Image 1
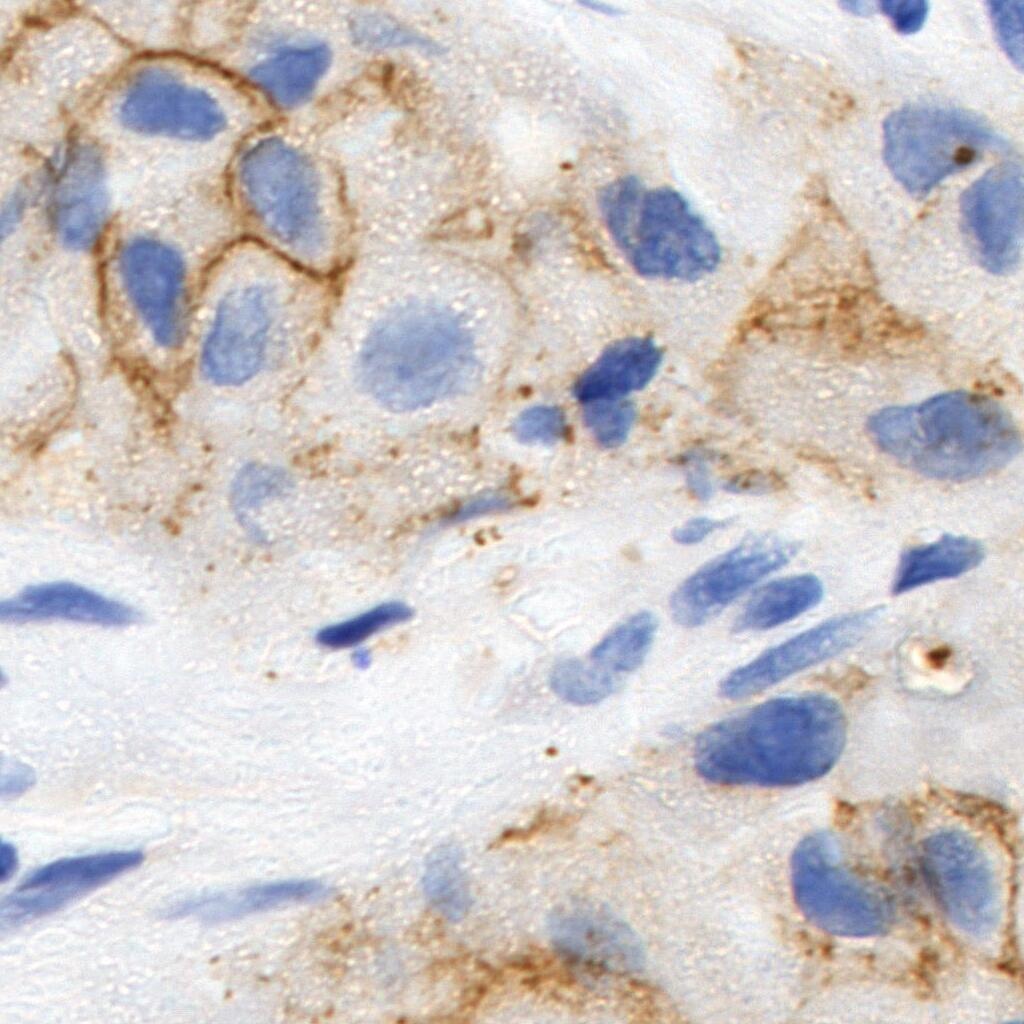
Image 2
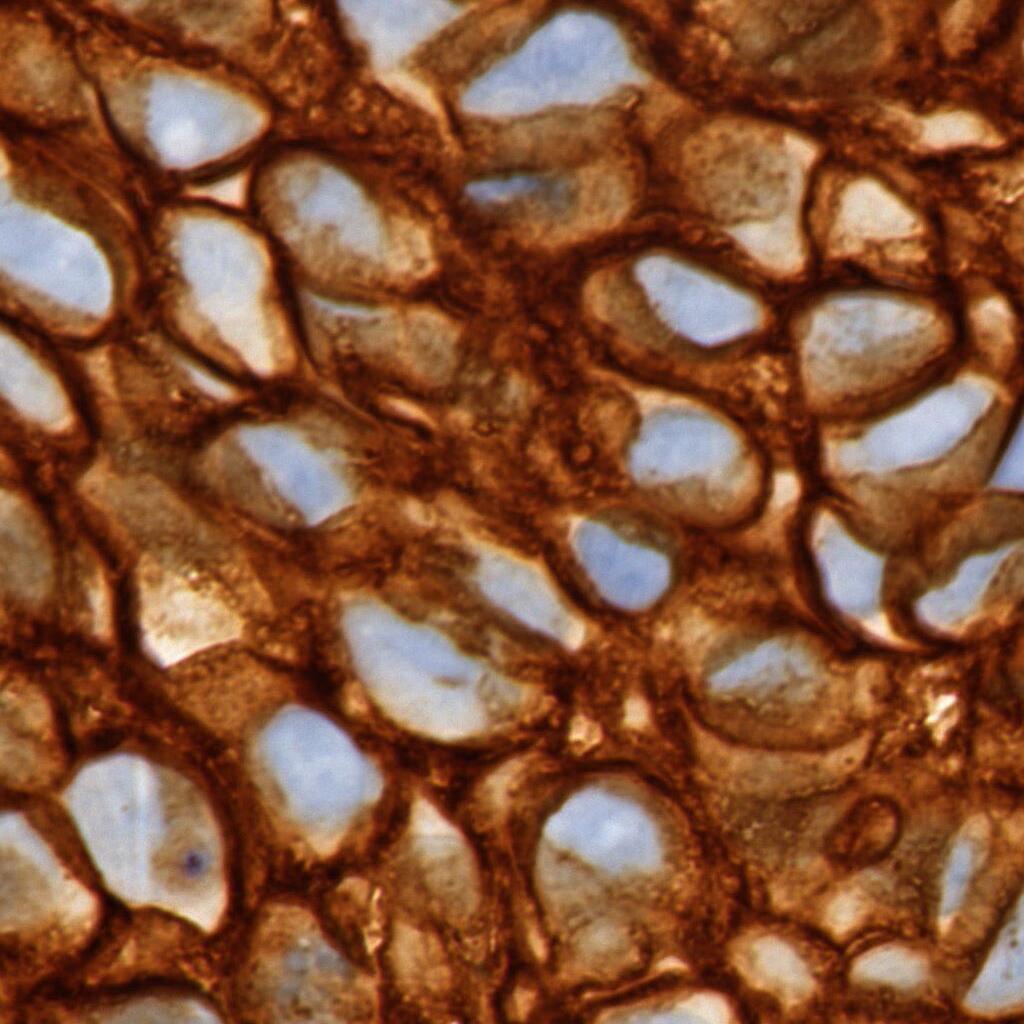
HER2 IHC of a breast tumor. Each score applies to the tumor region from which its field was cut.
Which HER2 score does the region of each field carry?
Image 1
IHC score of the tumor region: 2+ (equivocal).
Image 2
The region scores 3+, a score defined as strong, complete circumferential membrane staining in more than 10% of tumor cells. The result is positive.